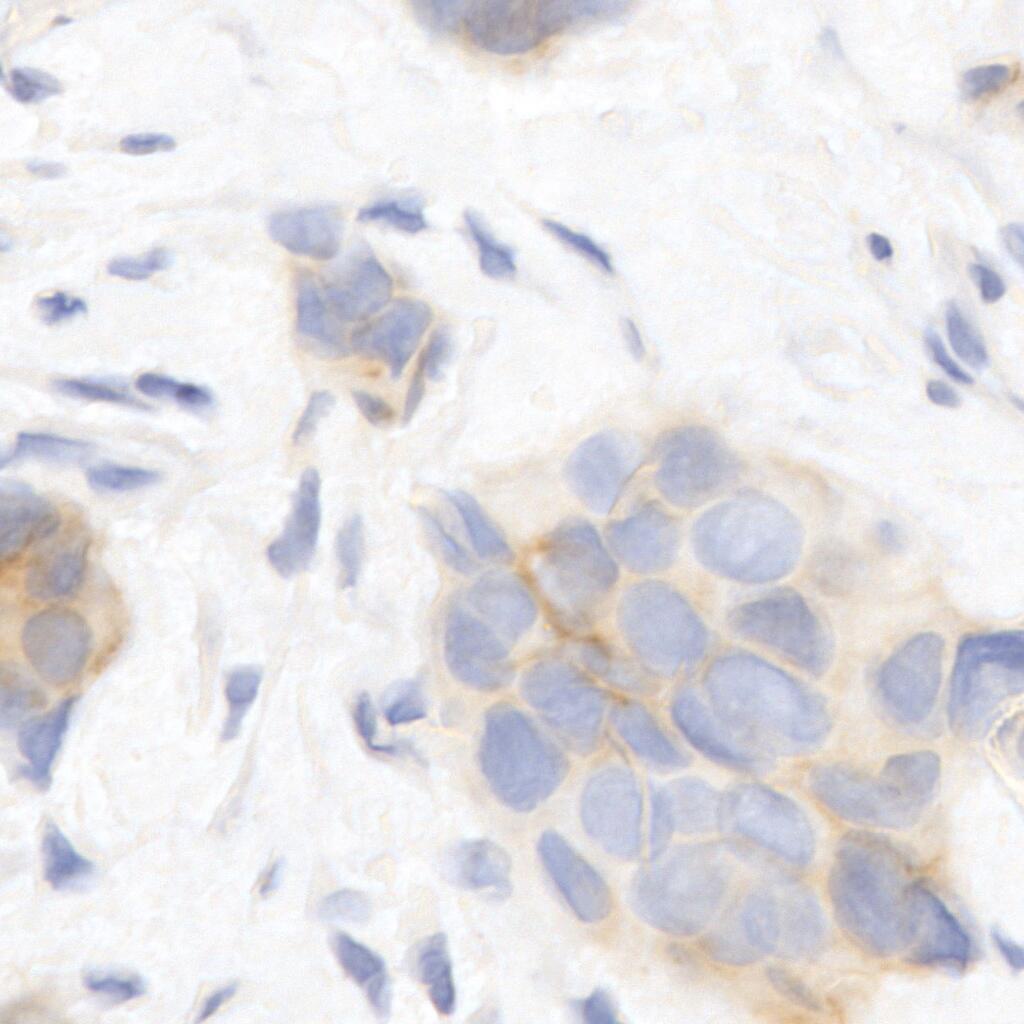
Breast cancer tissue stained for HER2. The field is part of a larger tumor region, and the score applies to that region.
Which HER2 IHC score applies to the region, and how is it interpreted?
The region is negative for HER2 by immunohistochemistry (score 1+). One field does not decide a patient's score, which is read over all tumor cells in the specimen.